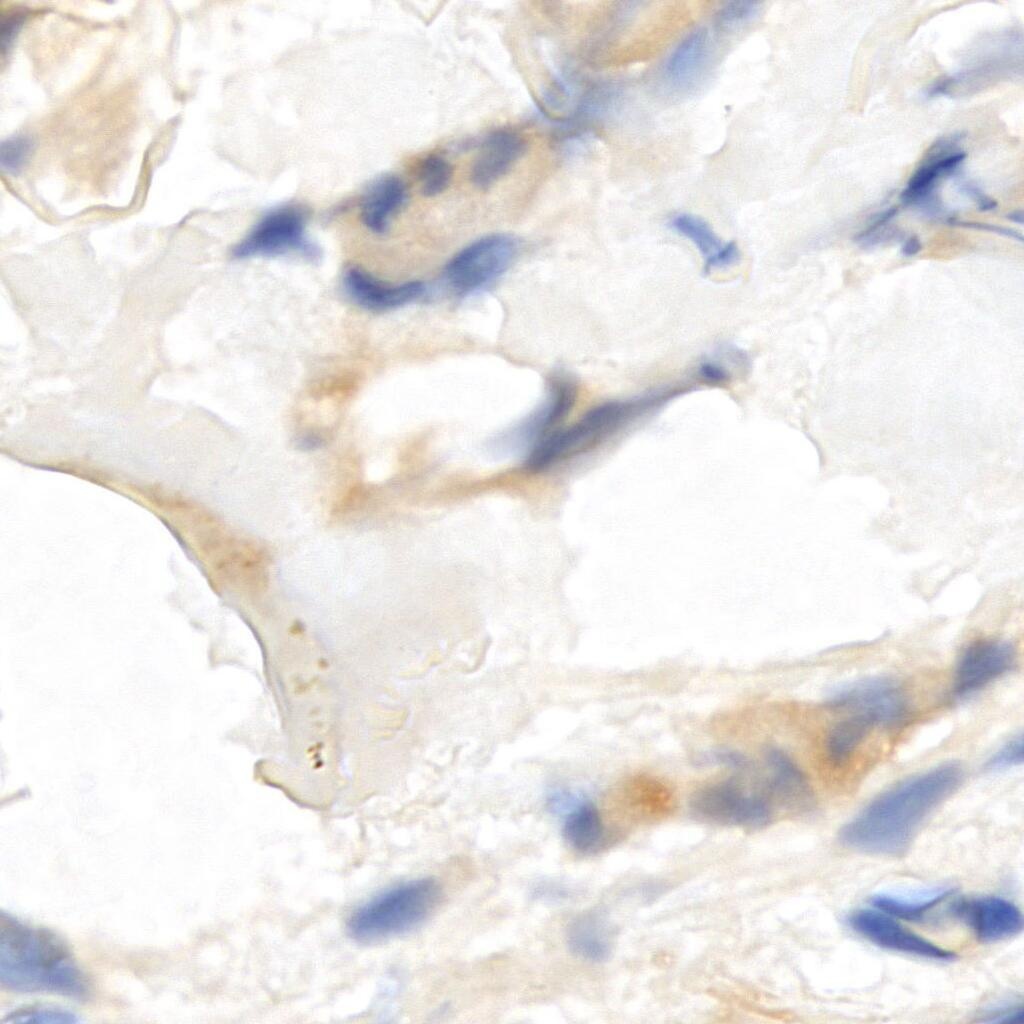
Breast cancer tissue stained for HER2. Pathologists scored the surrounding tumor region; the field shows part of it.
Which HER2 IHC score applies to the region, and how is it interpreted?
The region scores 0, which is negative.